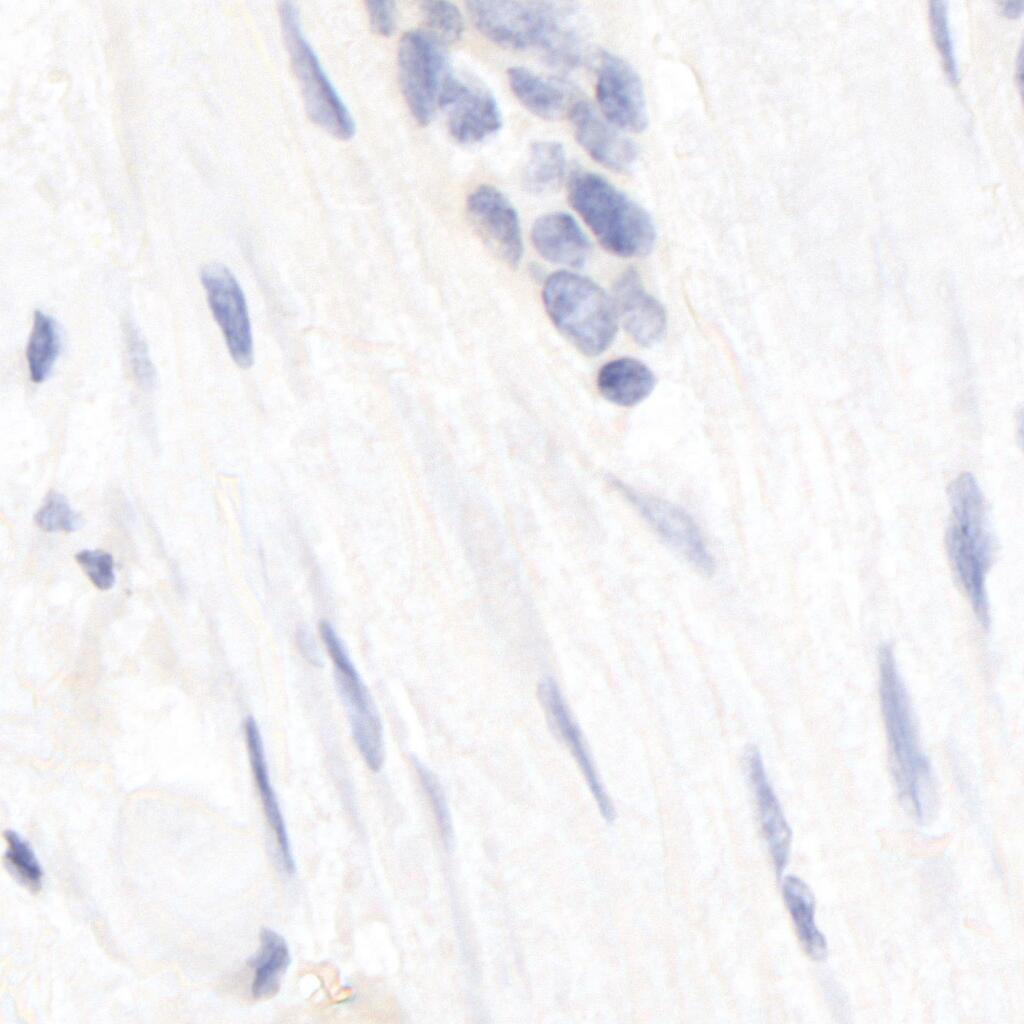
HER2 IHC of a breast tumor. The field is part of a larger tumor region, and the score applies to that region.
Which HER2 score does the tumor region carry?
HER2 score of the region: 0 (negative).